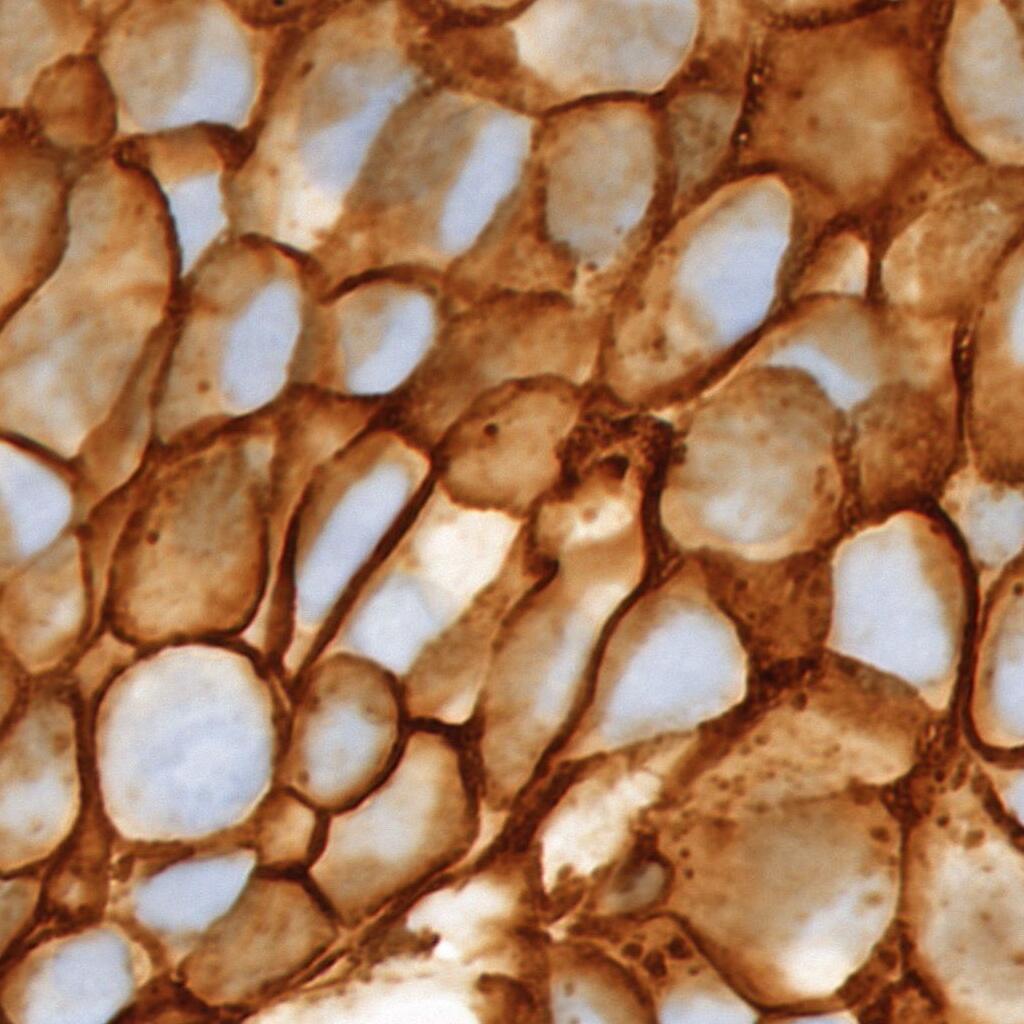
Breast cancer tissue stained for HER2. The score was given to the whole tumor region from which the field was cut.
Region's HER2 IHC score: 3+
Interpretation: positive